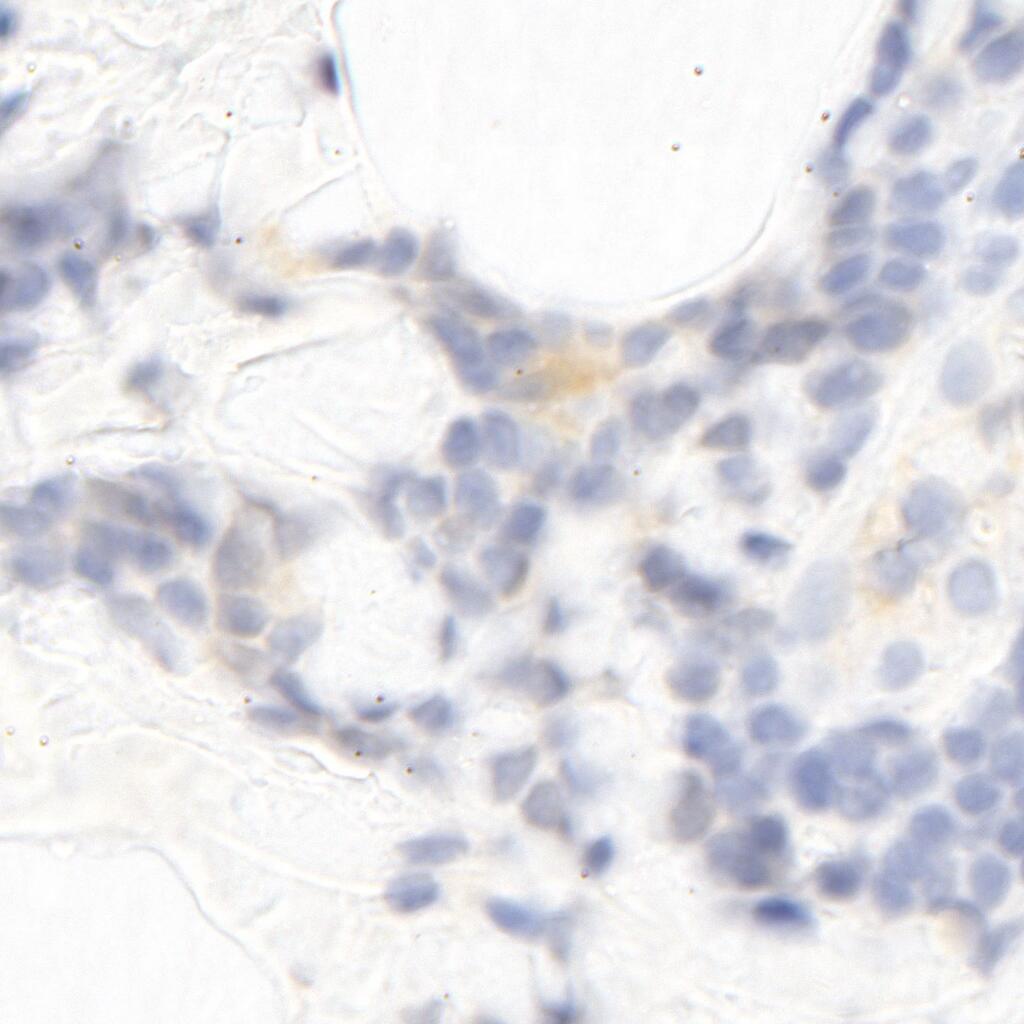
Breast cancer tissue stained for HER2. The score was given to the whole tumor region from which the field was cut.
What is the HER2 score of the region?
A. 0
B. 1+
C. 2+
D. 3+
A. 0